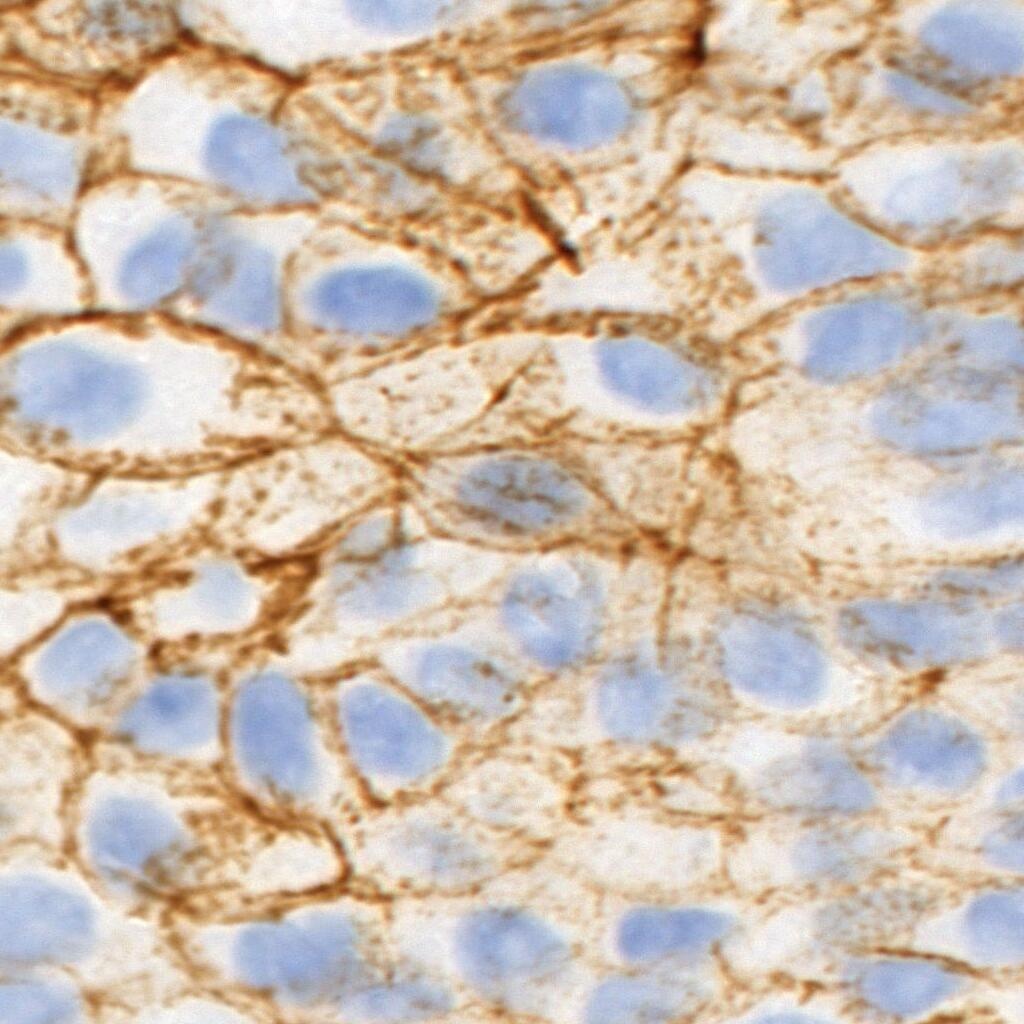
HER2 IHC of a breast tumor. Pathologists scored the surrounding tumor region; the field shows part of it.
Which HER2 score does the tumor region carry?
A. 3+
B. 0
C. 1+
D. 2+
D. 2+